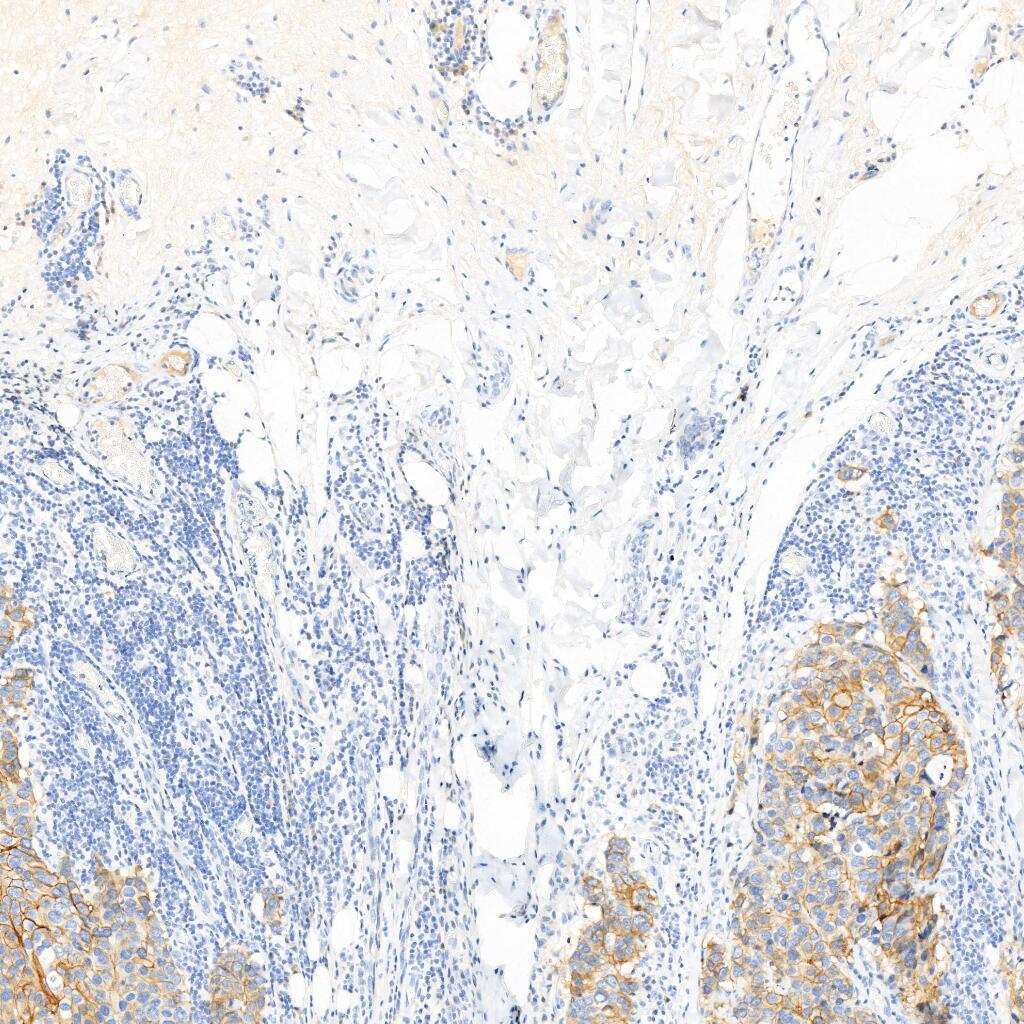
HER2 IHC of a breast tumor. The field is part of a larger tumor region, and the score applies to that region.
IHC score of the tumor region: 2+
Interpretation: equivocal